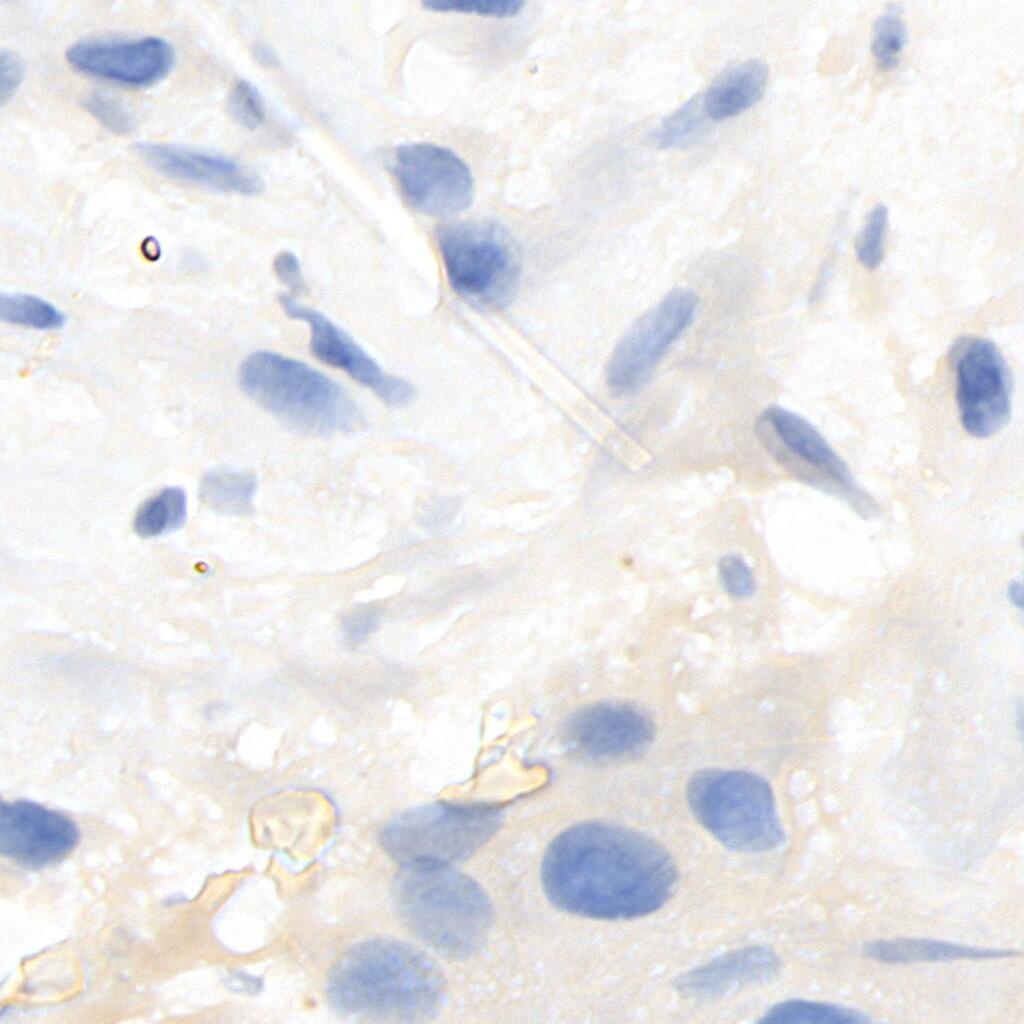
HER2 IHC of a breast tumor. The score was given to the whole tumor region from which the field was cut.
The region scores 0, which is negative.